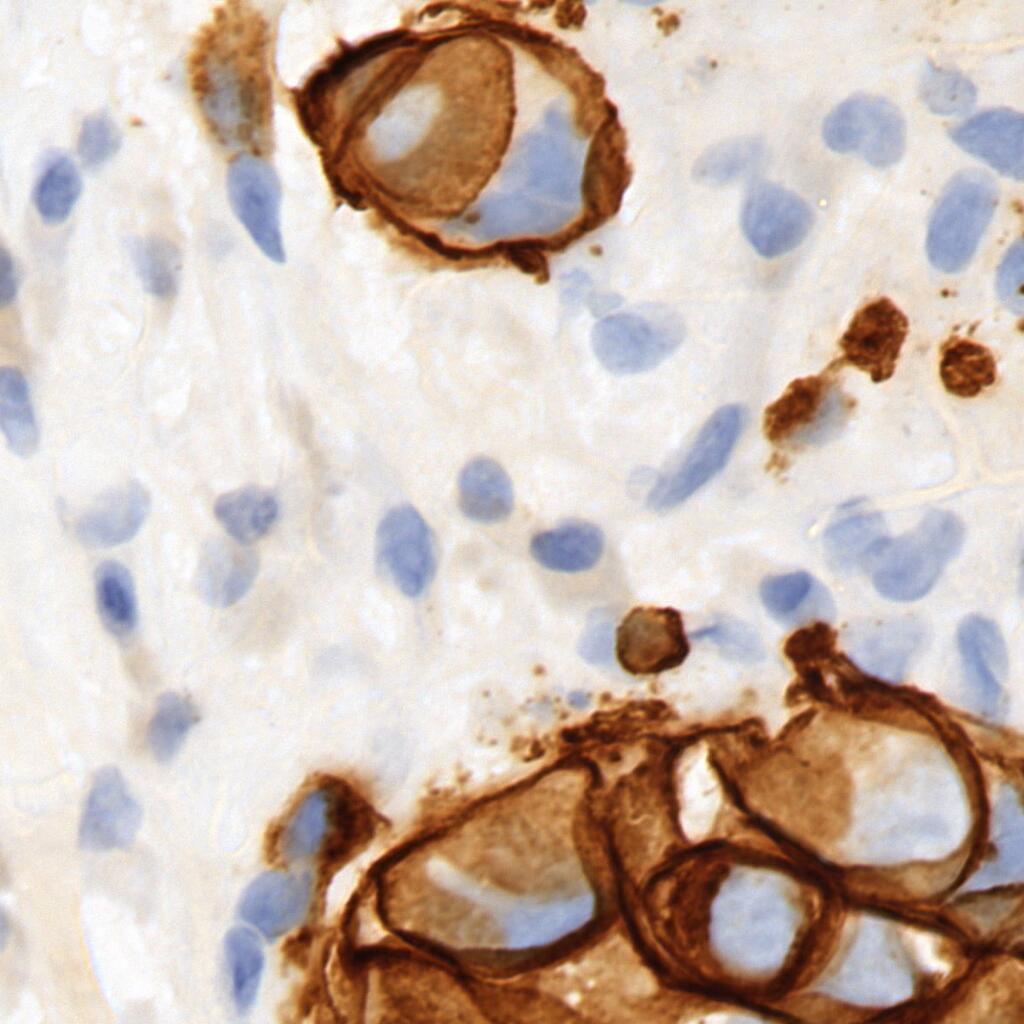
HER2 immunohistochemistry of breast cancer at high magnification.
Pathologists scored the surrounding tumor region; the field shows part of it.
IHC score of the tumor region: 3+
Interpretation: positive